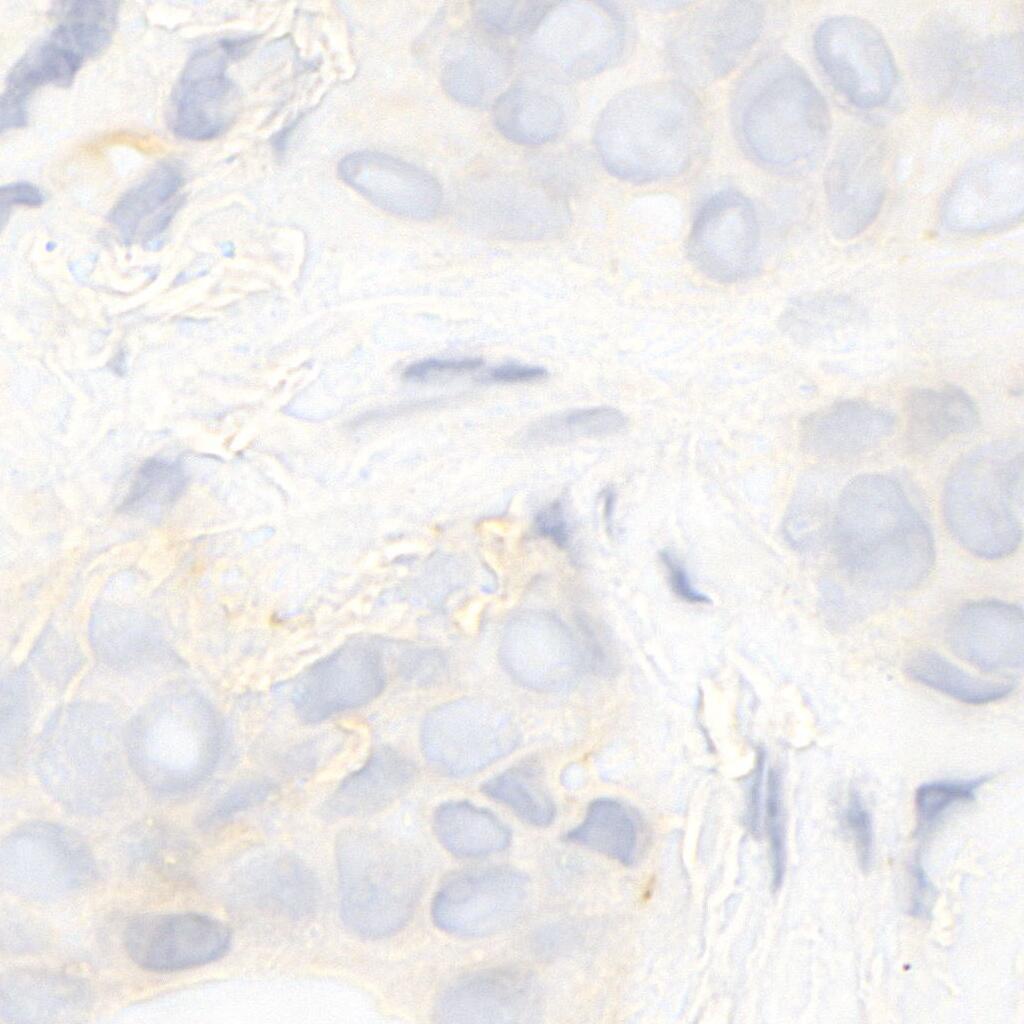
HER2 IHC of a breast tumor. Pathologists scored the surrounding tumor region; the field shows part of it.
IHC score of the tumor region: 0
Interpretation: negative